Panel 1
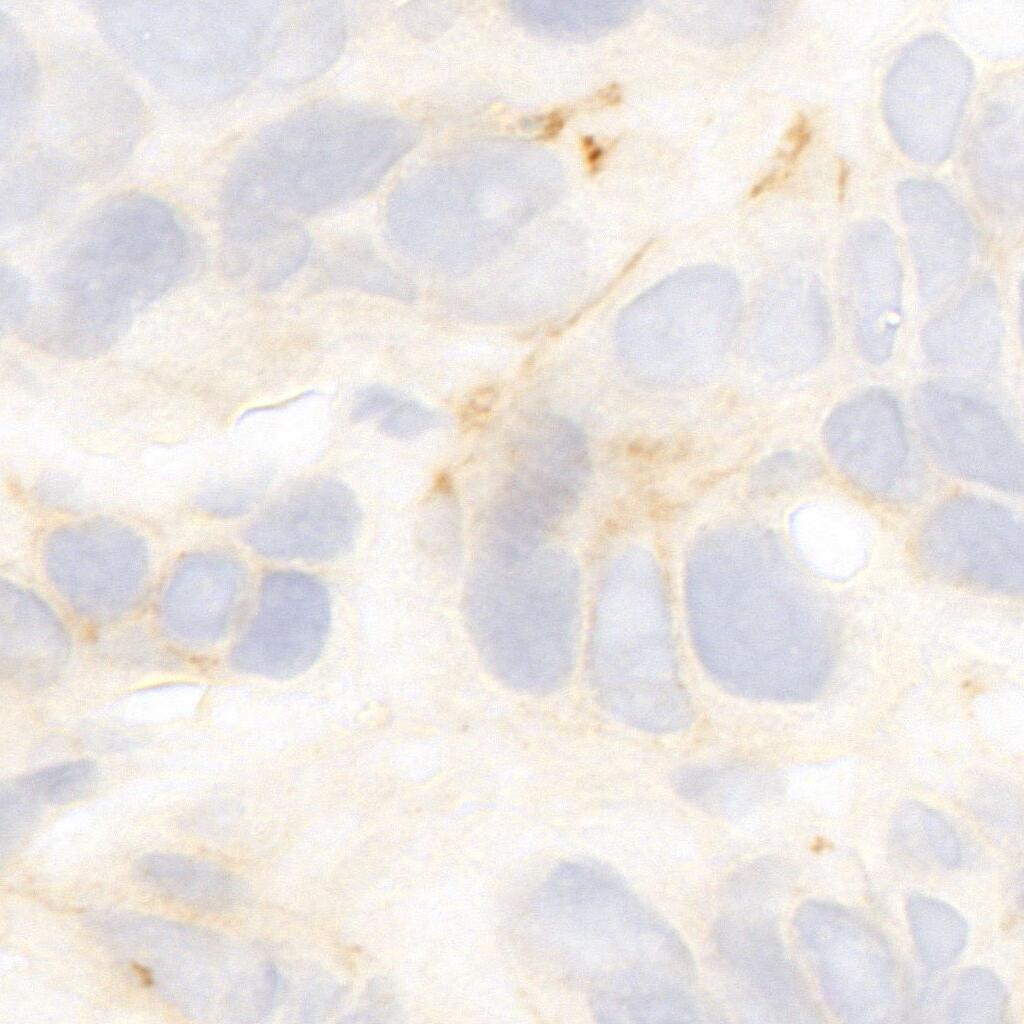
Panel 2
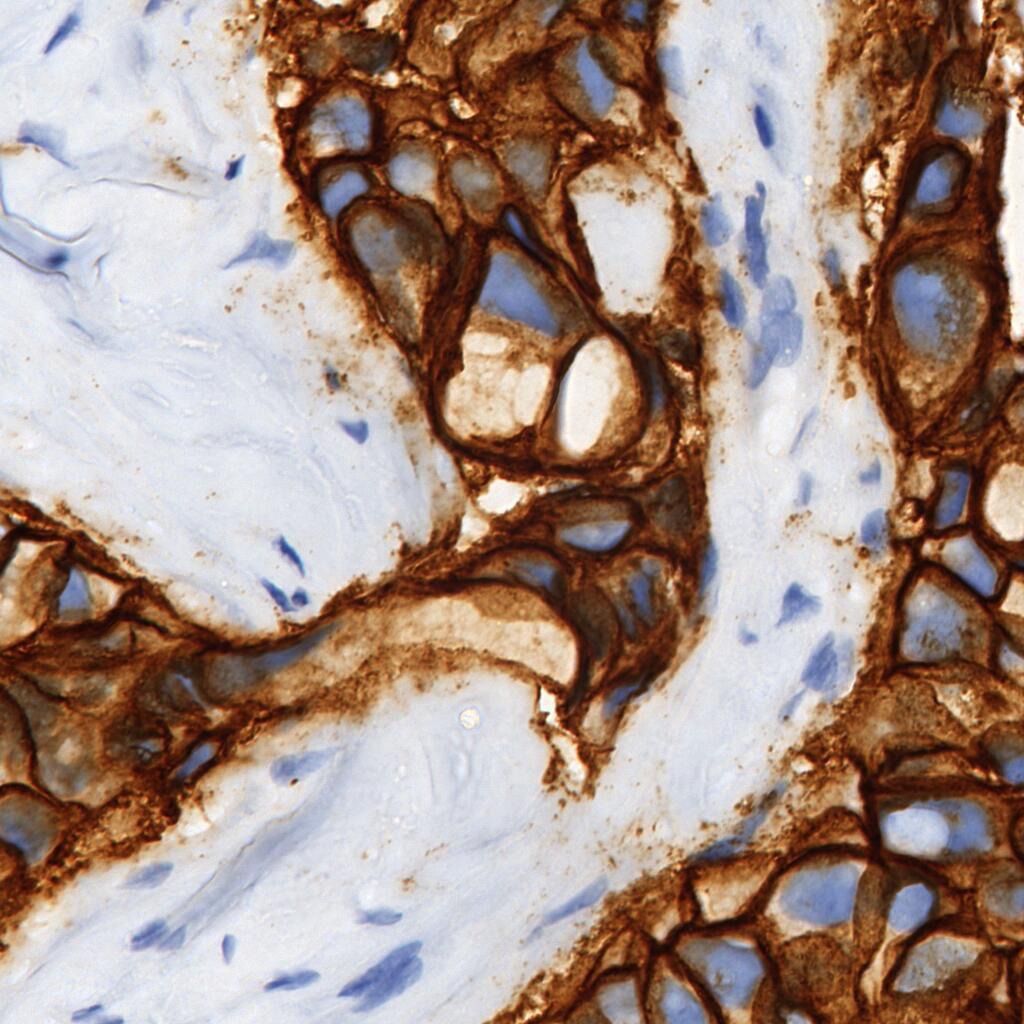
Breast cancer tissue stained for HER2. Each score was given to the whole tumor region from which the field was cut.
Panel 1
{"region_her2_score": "1+", "interpretation": "negative"}
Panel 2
{"region_her2_ihc_score": "3+", "interpretation": "positive"}